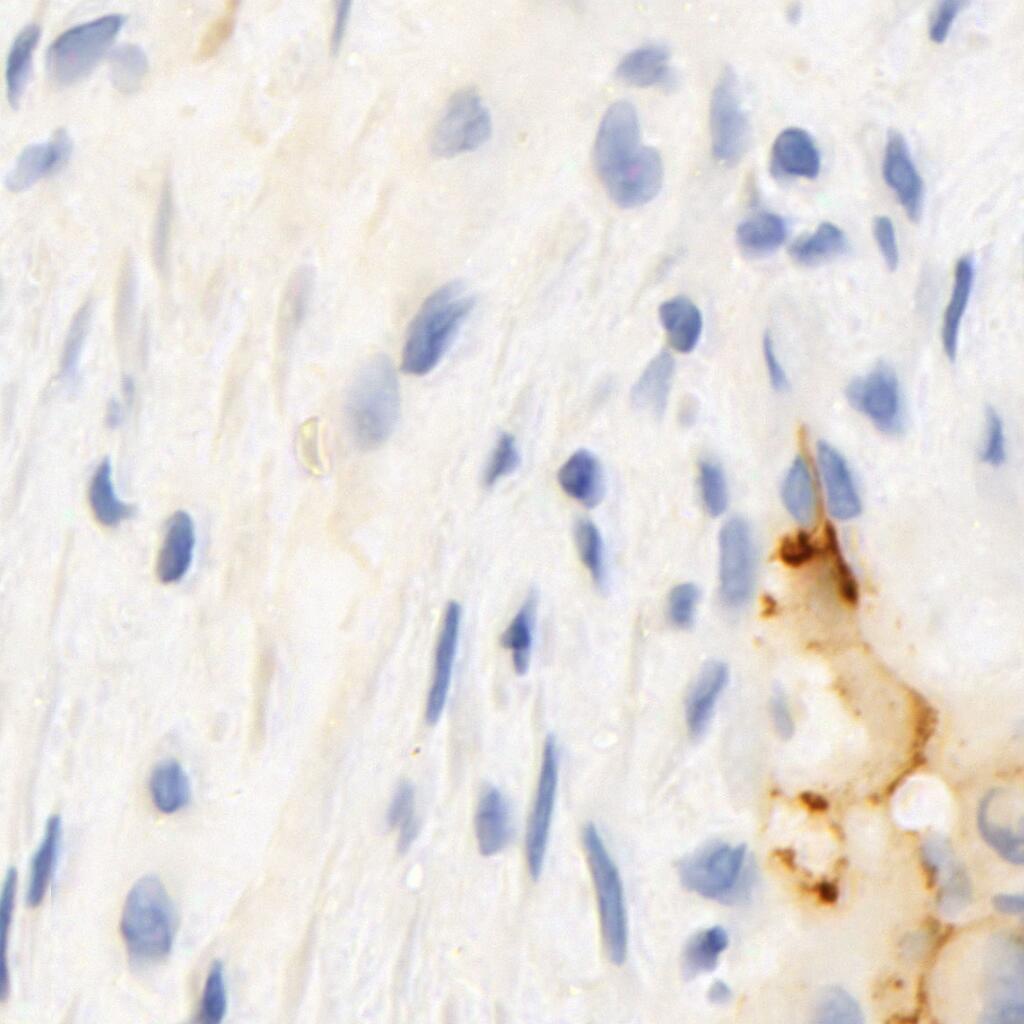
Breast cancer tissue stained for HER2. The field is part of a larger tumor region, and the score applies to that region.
HER2 score of the region: 1+
Interpretation: negative